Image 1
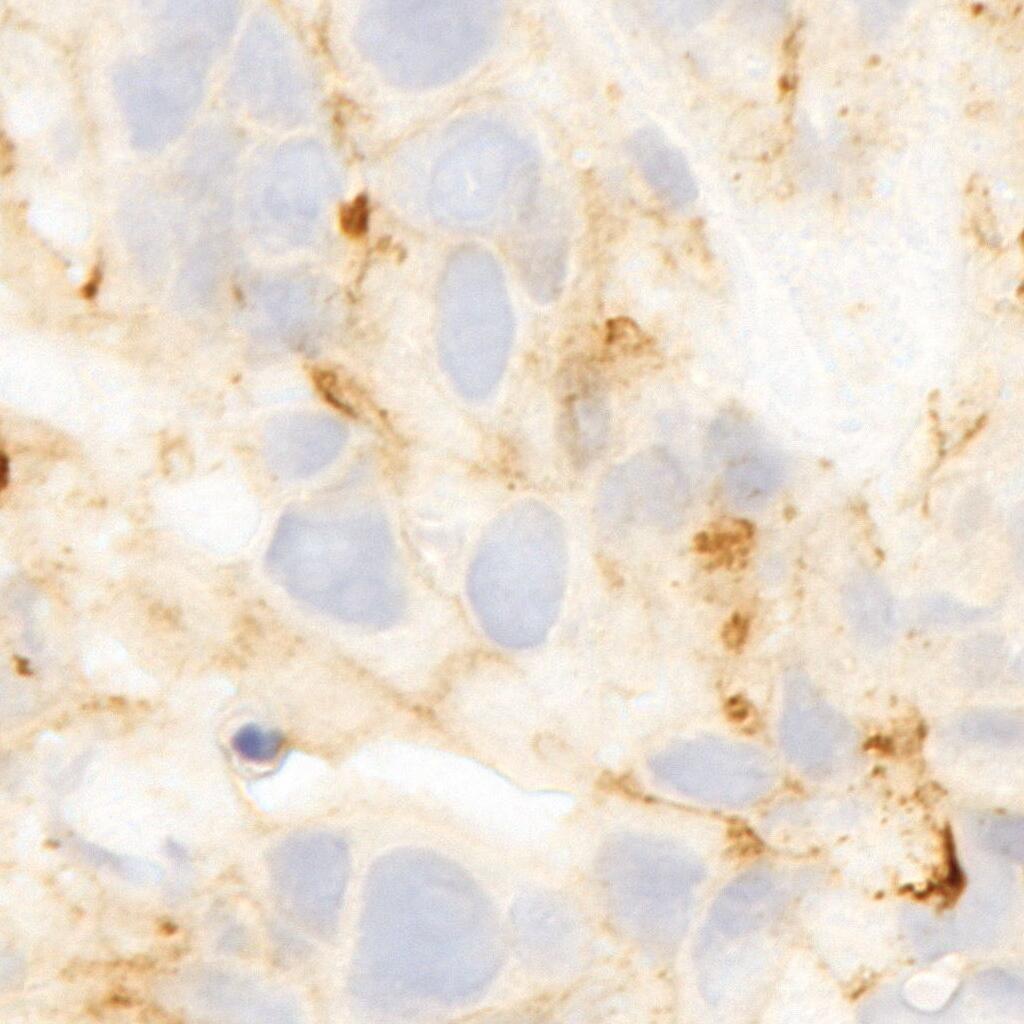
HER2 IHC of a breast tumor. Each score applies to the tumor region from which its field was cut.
The region is negative for HER2 by immunohistochemistry (score 1+). One field does not decide a patient's score, which is read over all tumor cells in the specimen.
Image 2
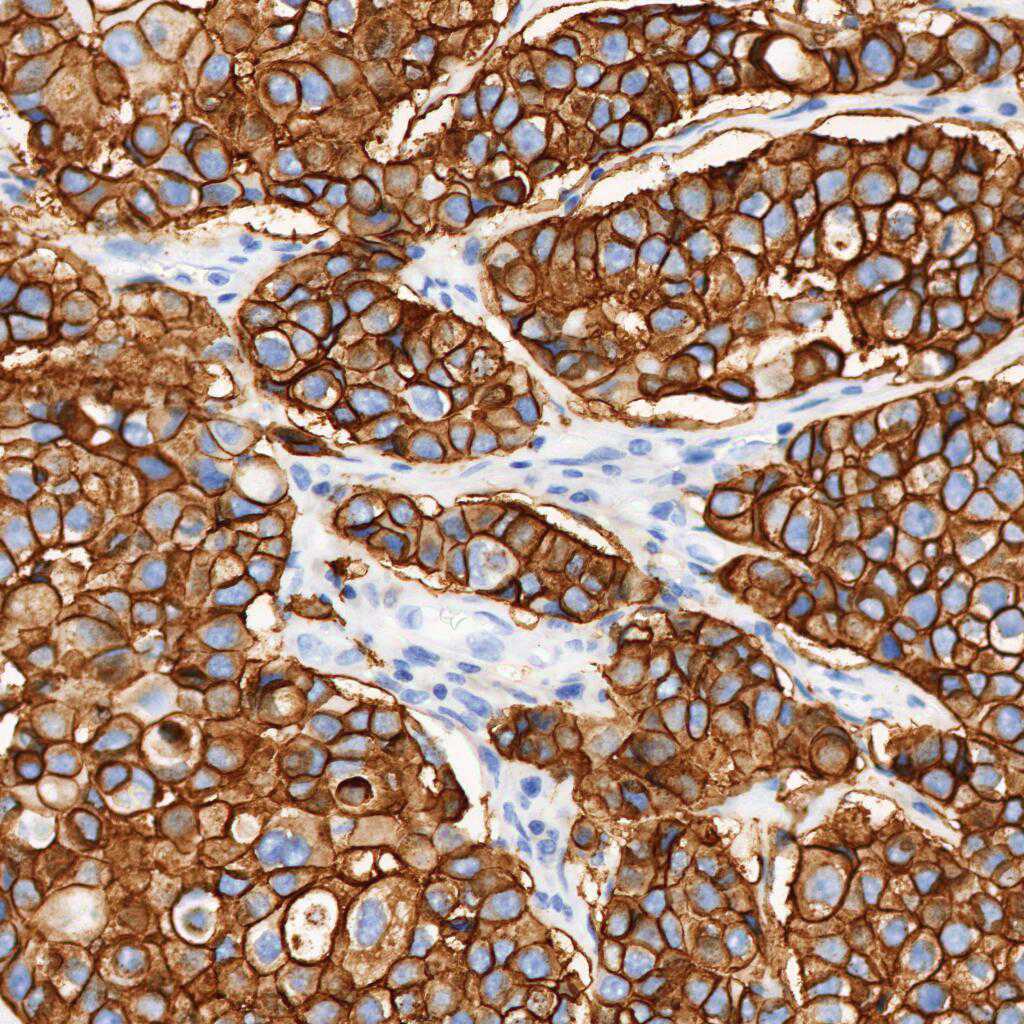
The region scores 3+, a score defined as strong, complete circumferential membrane staining in more than 10% of tumor cells. The result is positive.
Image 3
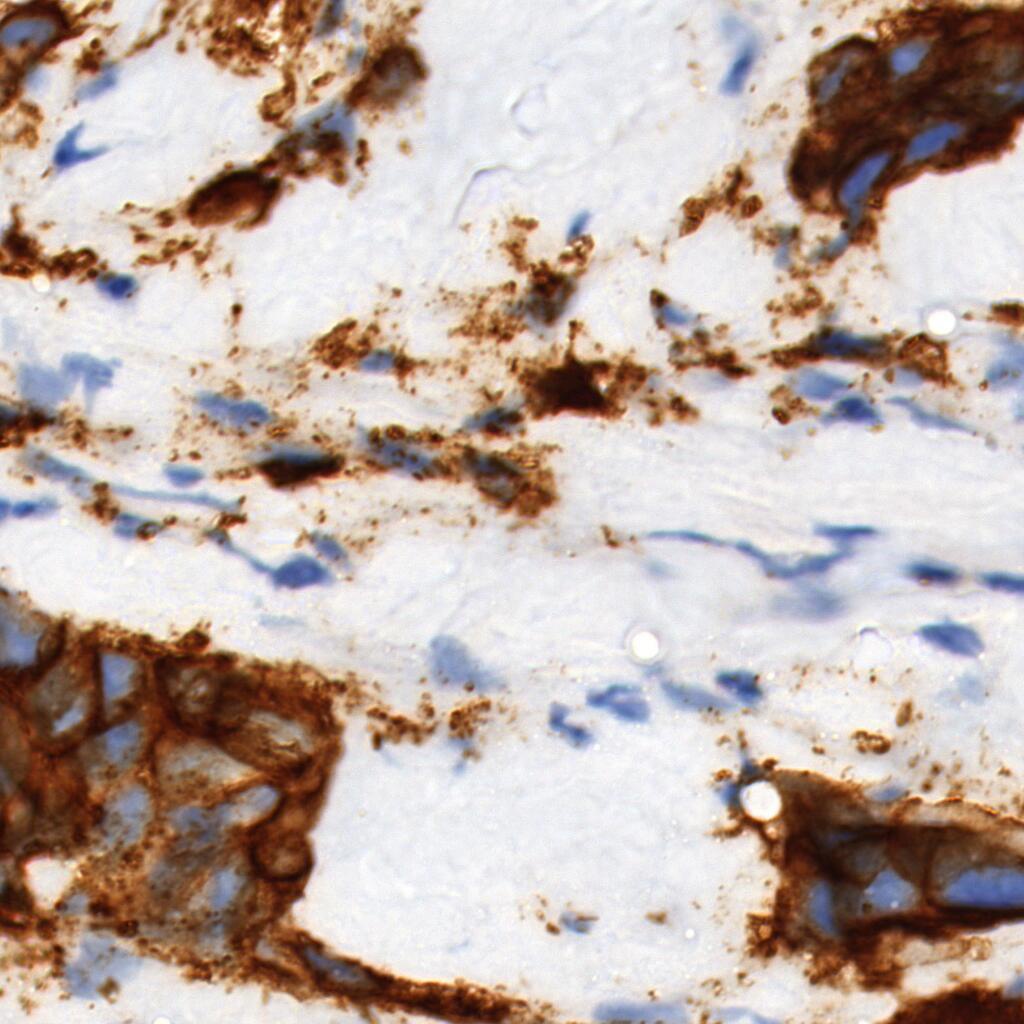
IHC score of the tumor region: 3+, positive.